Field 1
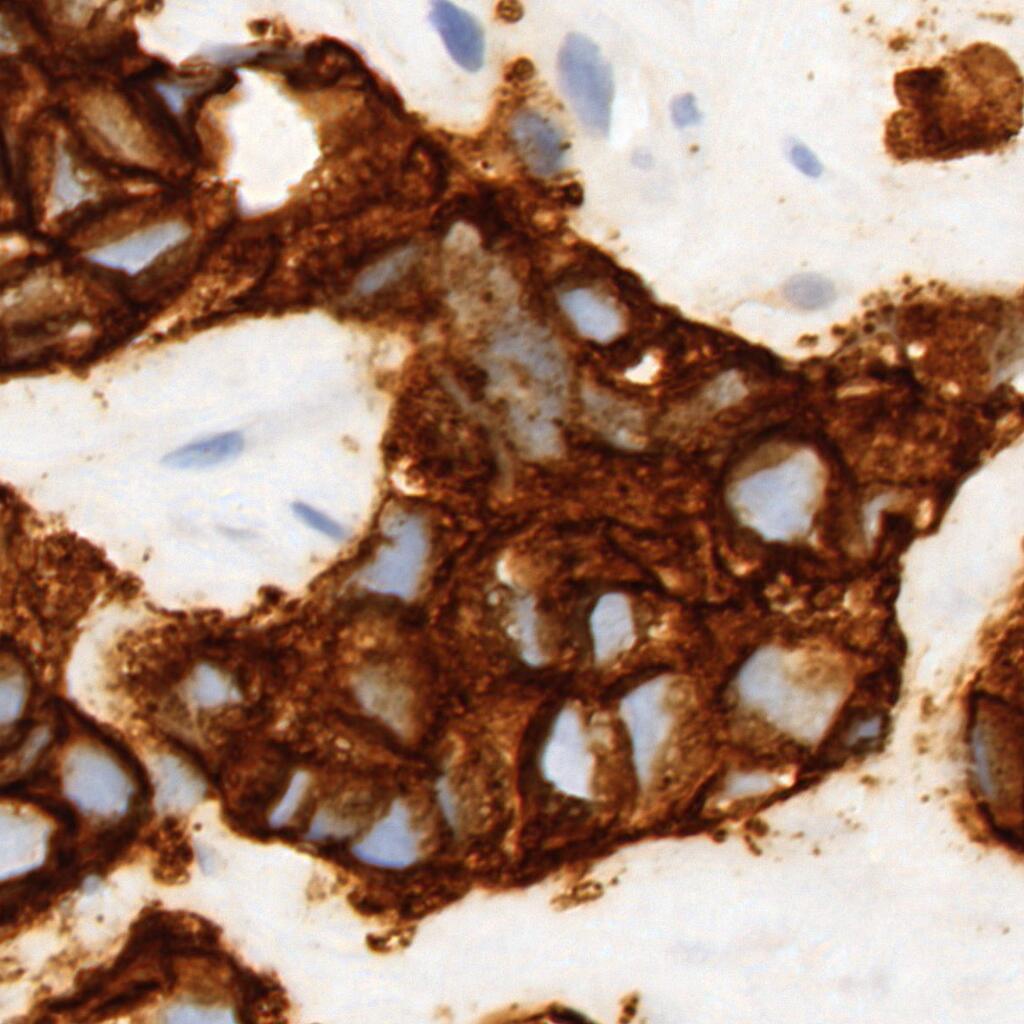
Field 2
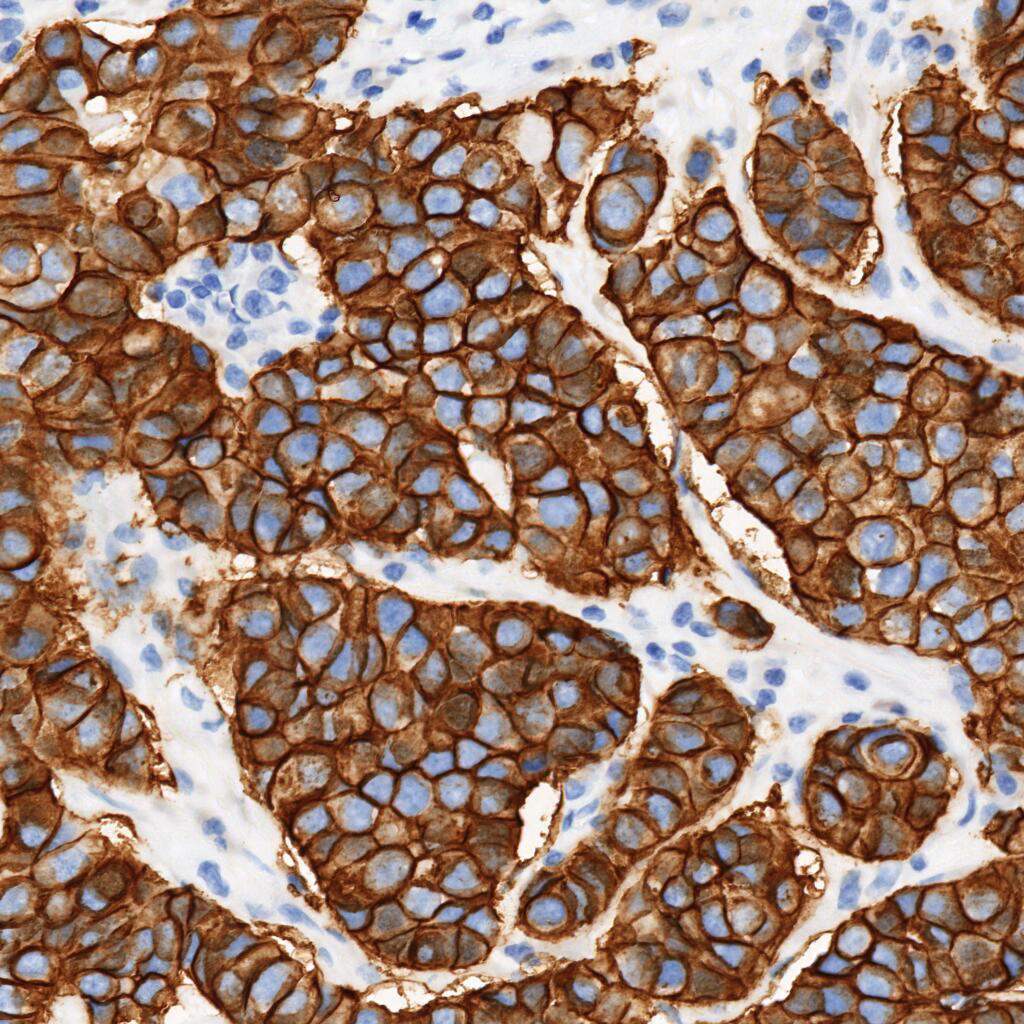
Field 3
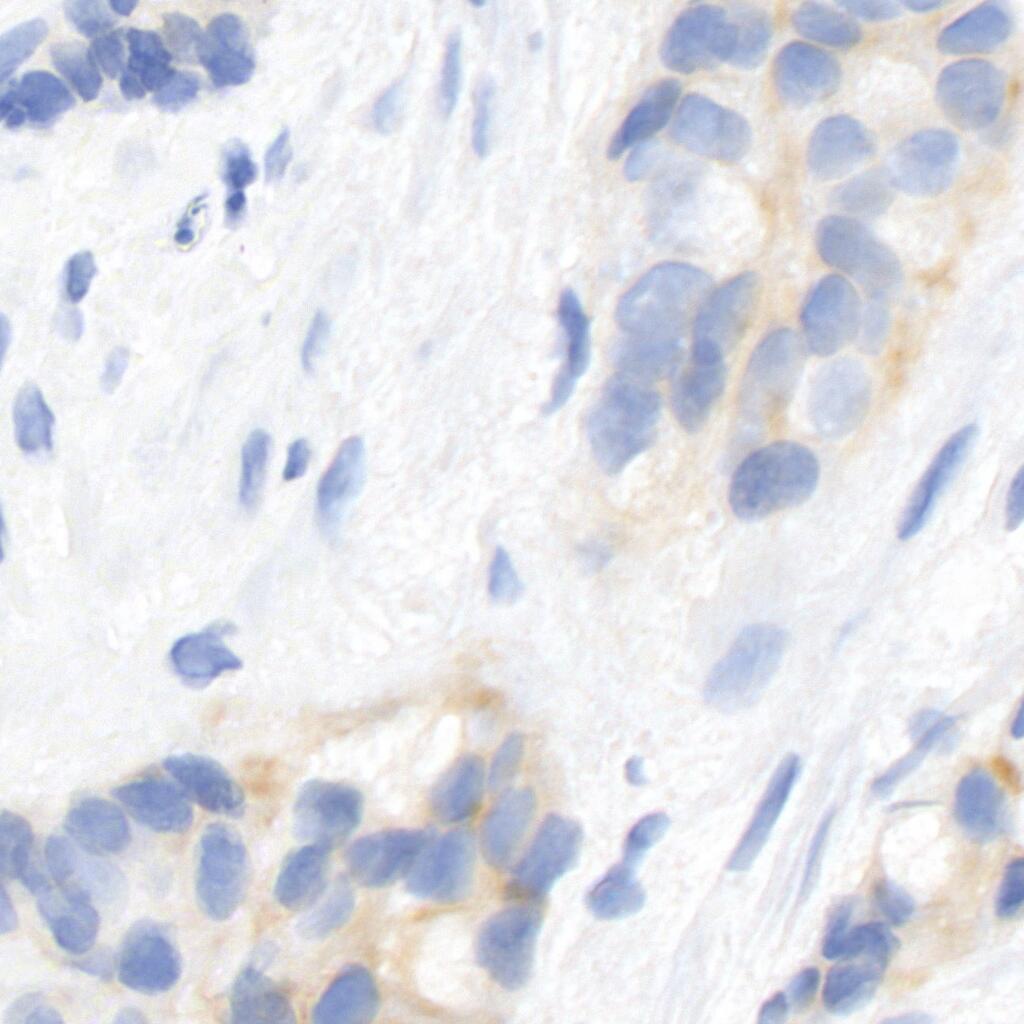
HER2 IHC of a breast tumor.
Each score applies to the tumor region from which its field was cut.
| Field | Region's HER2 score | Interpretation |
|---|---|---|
| 1 | 3+ | positive |
| 2 | 3+ | positive |
| 3 | 1+ | negative |